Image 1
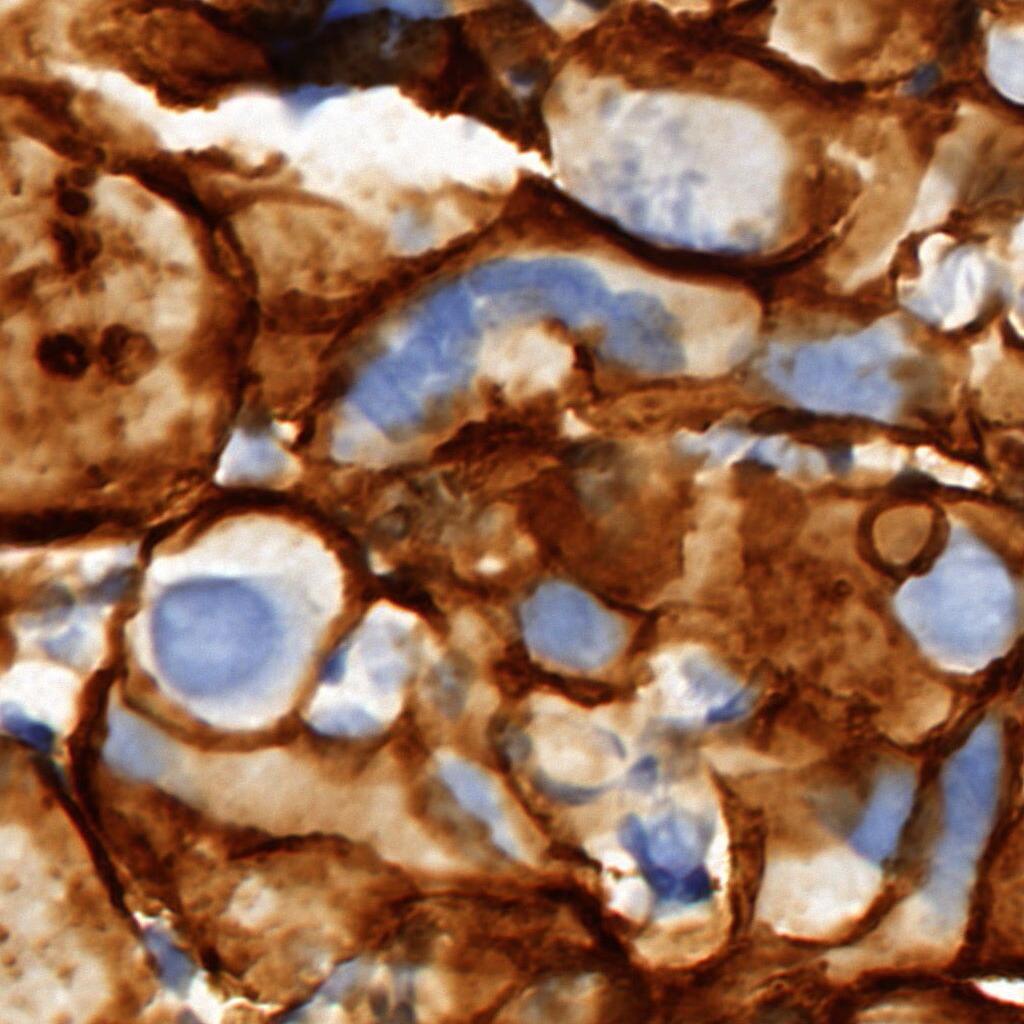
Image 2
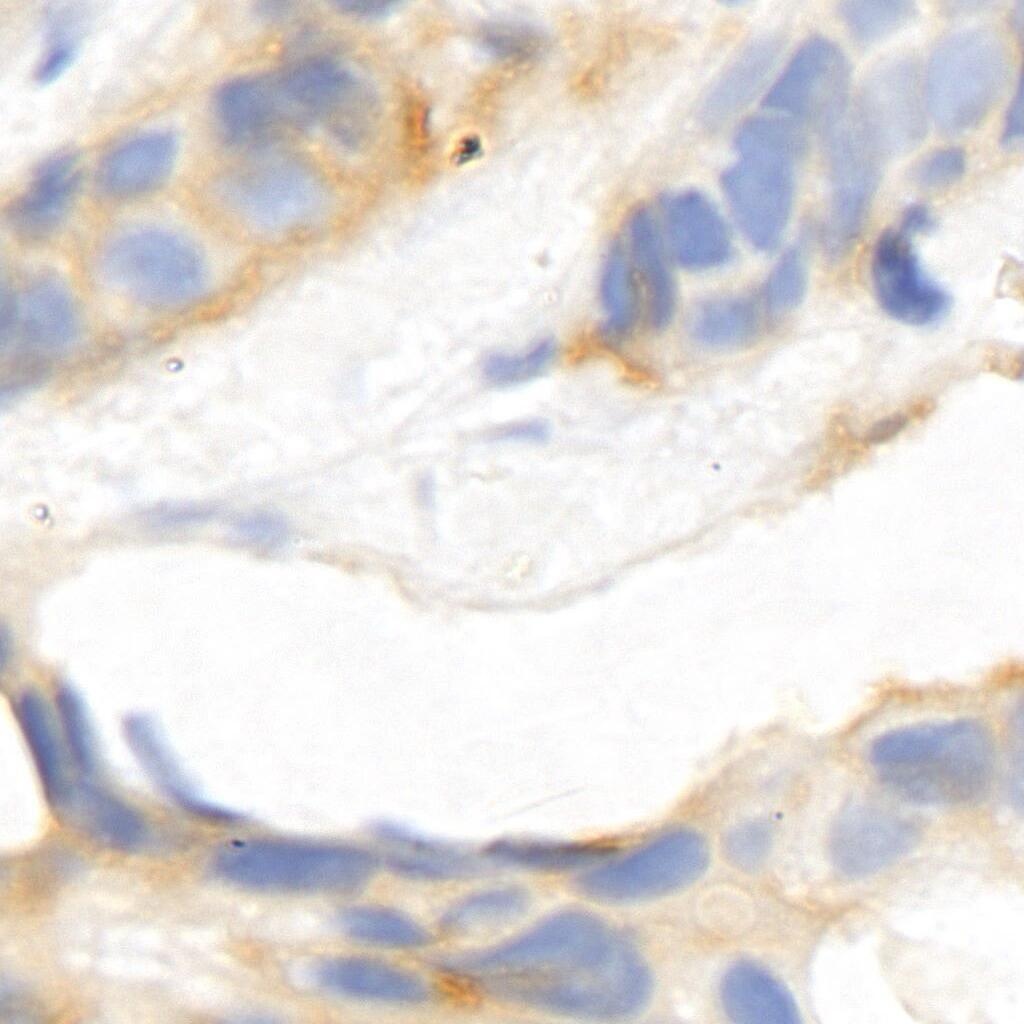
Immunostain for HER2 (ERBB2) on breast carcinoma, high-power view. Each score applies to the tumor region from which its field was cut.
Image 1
HER2 score of the region: 3+
Interpretation: positive
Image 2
IHC score of the tumor region: 2+
Interpretation: equivocal